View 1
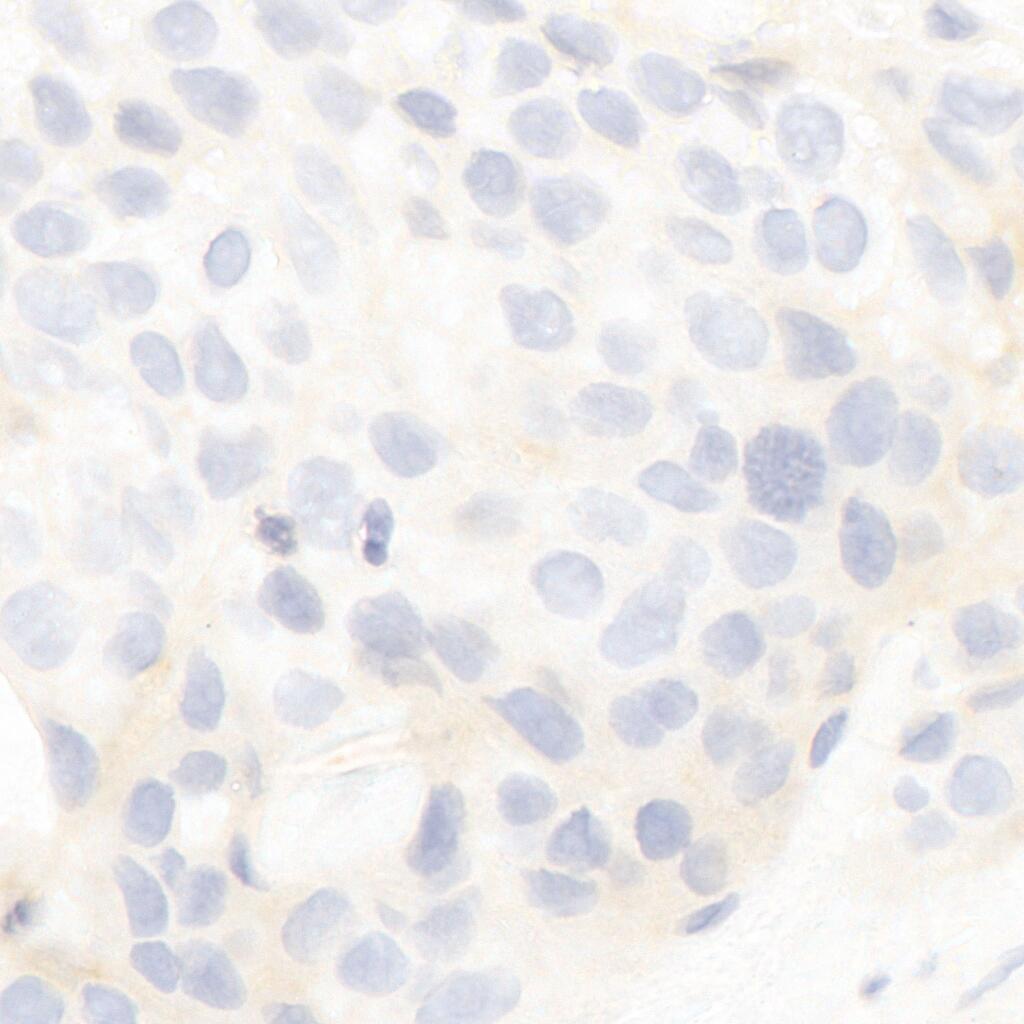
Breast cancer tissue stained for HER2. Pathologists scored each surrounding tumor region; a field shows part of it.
IHC score of the tumor region: 0 (negative).
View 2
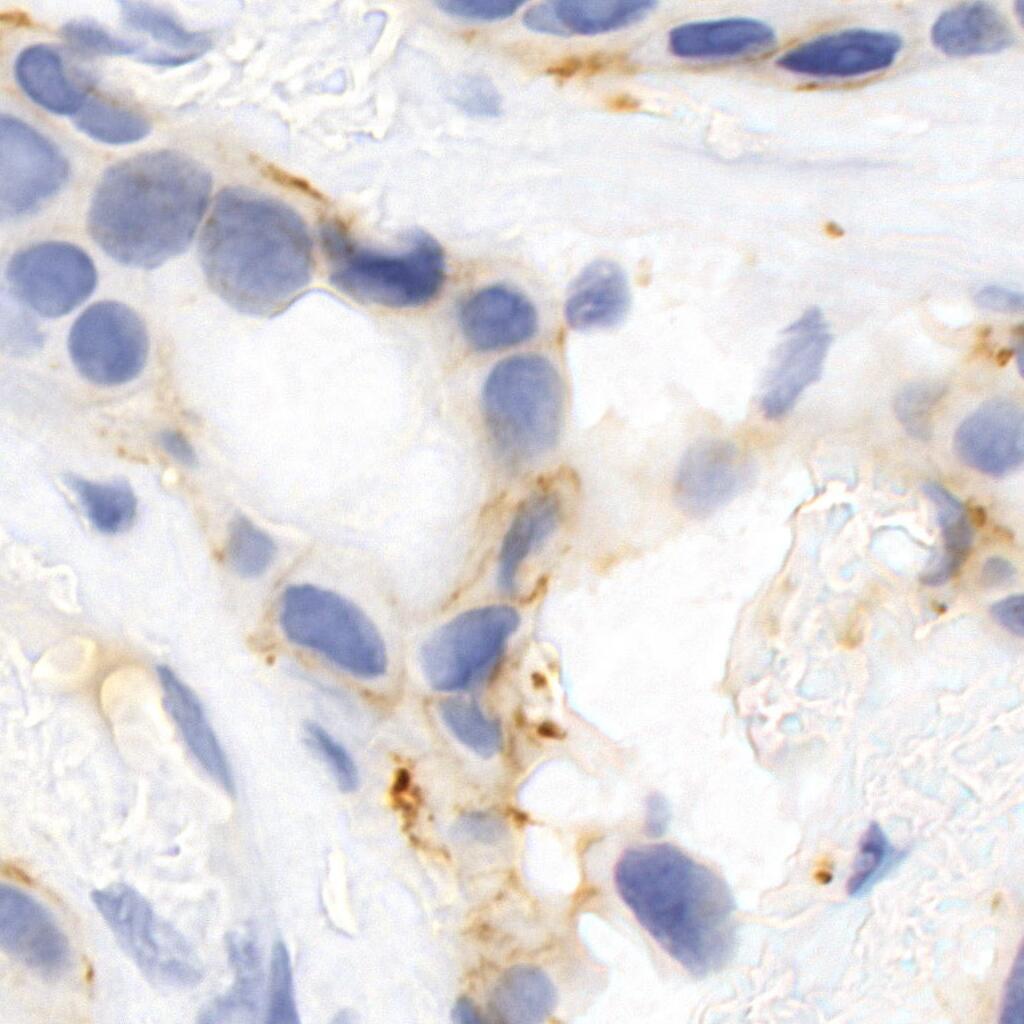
IHC score of the tumor region: 1+, negative.